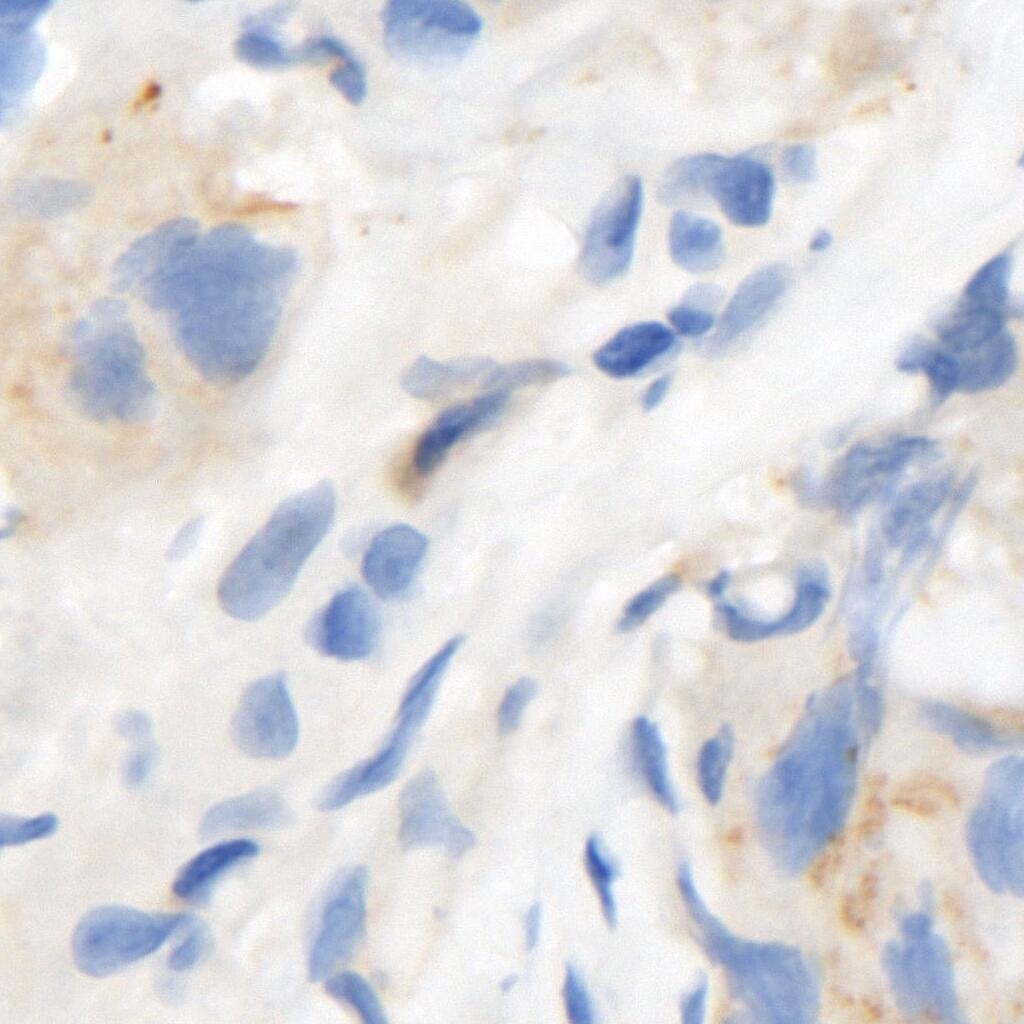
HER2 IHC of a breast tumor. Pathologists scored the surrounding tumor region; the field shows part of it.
The region scores 0, which is negative.